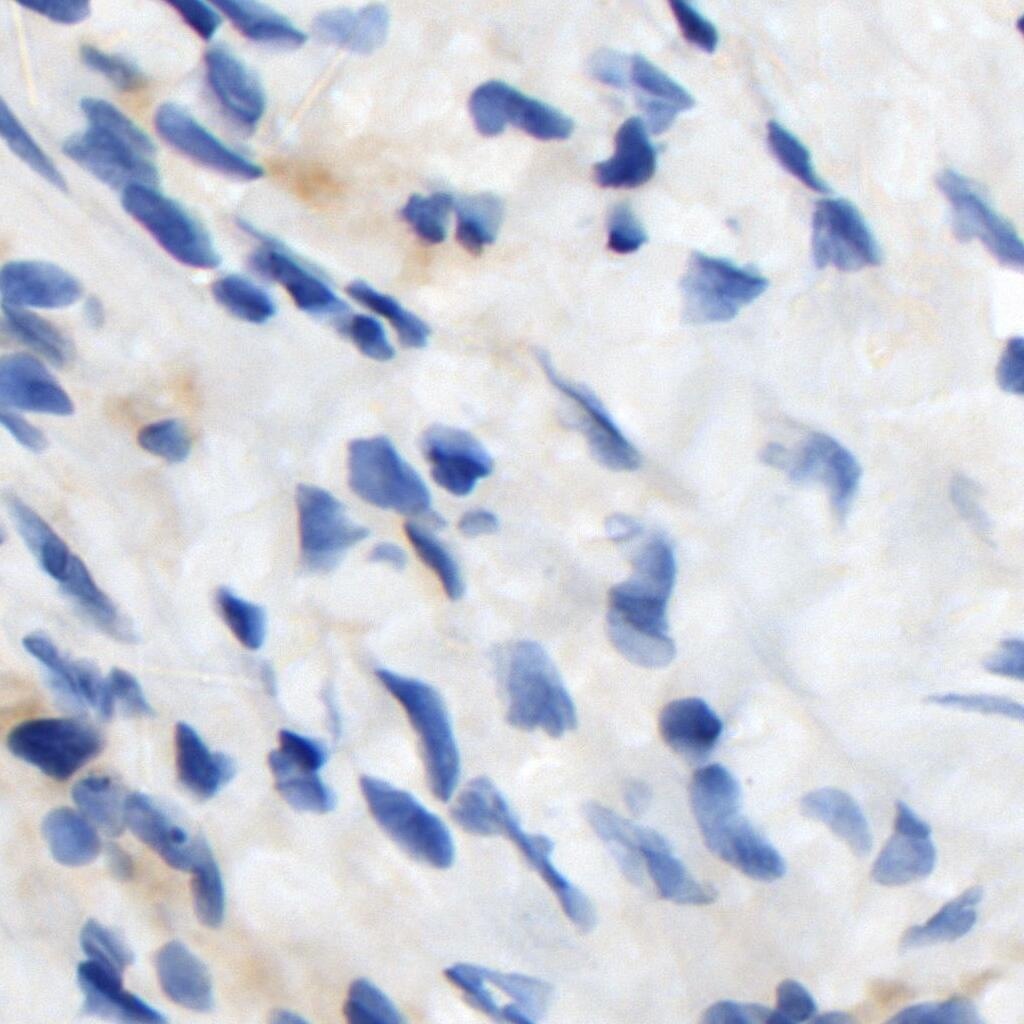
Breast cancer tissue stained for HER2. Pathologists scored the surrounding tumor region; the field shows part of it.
HER2 score of the region: 0
Interpretation: negative